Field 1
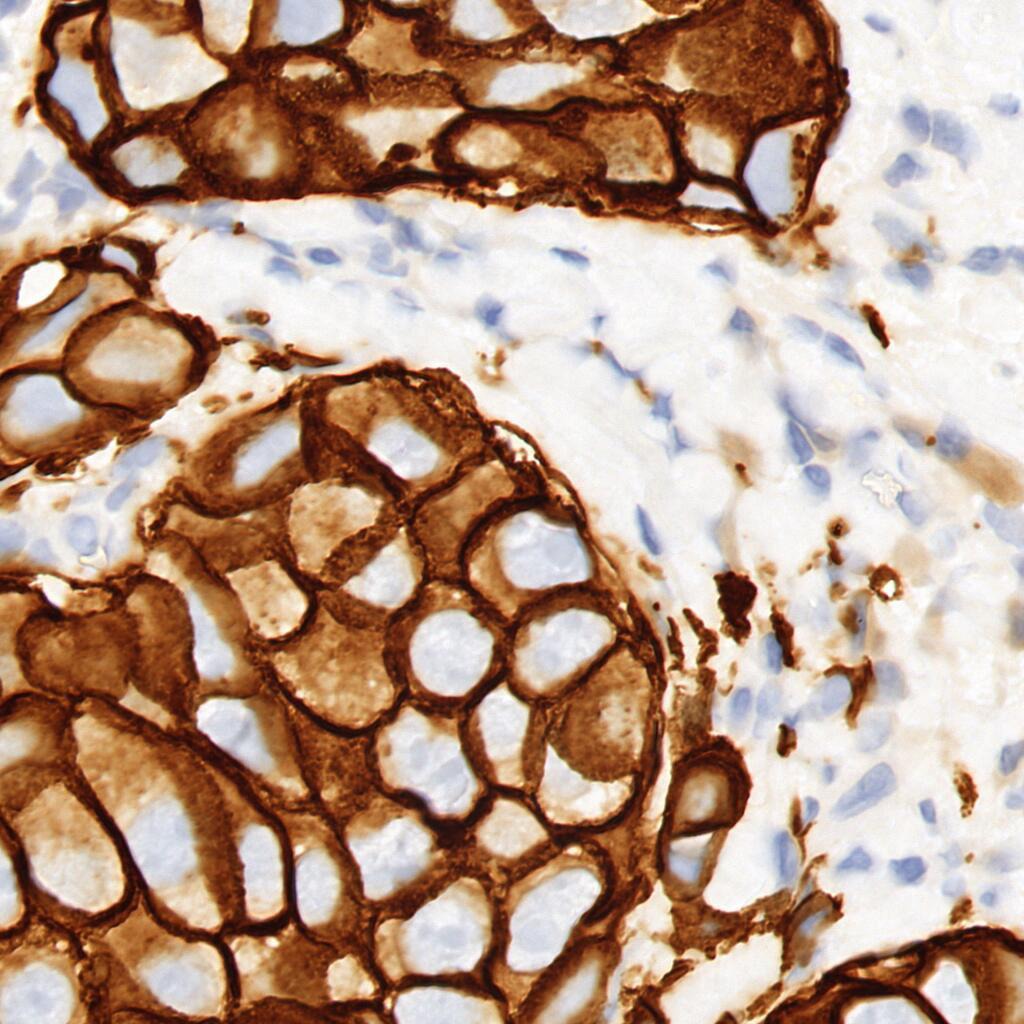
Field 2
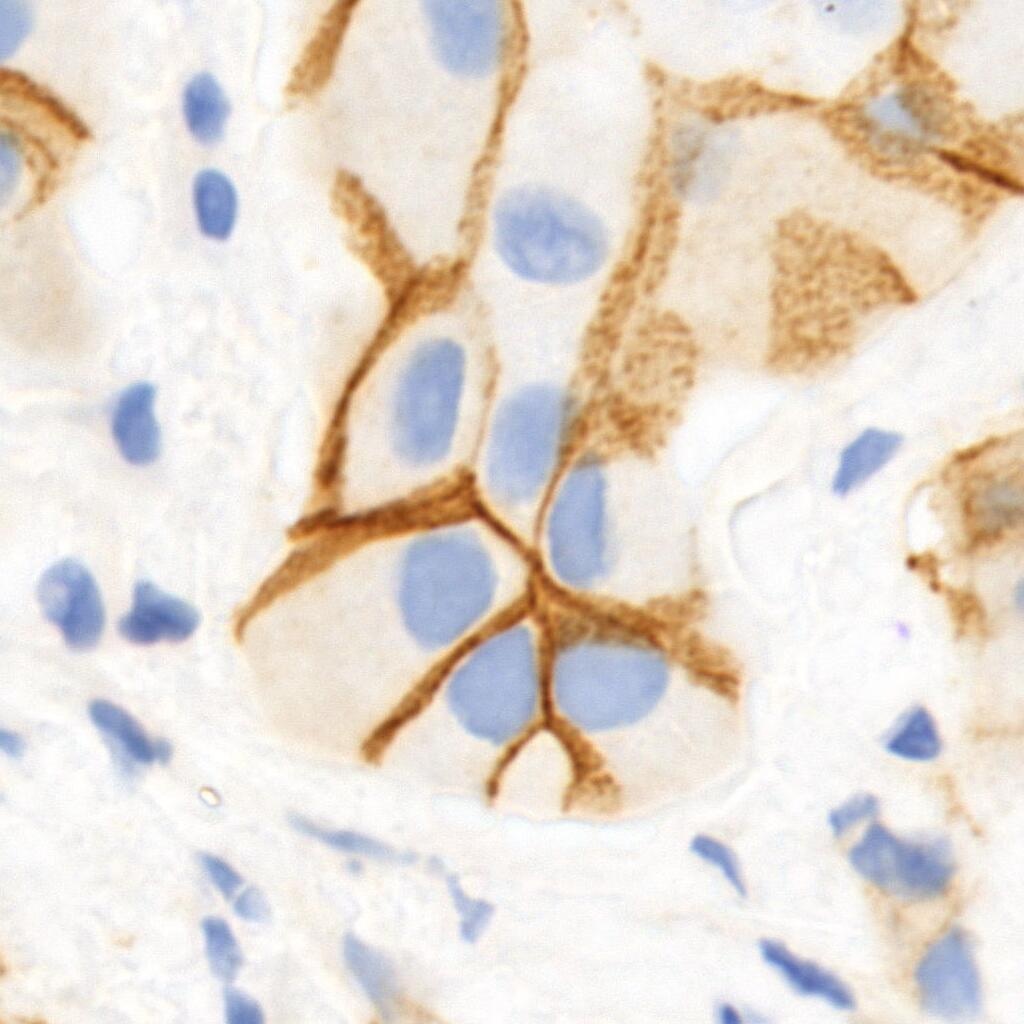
HER2 immunohistochemistry of breast cancer at high magnification.
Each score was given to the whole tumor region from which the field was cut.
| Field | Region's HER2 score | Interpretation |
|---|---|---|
| 1 | 3+ | positive |
| 2 | 2+ | equivocal |